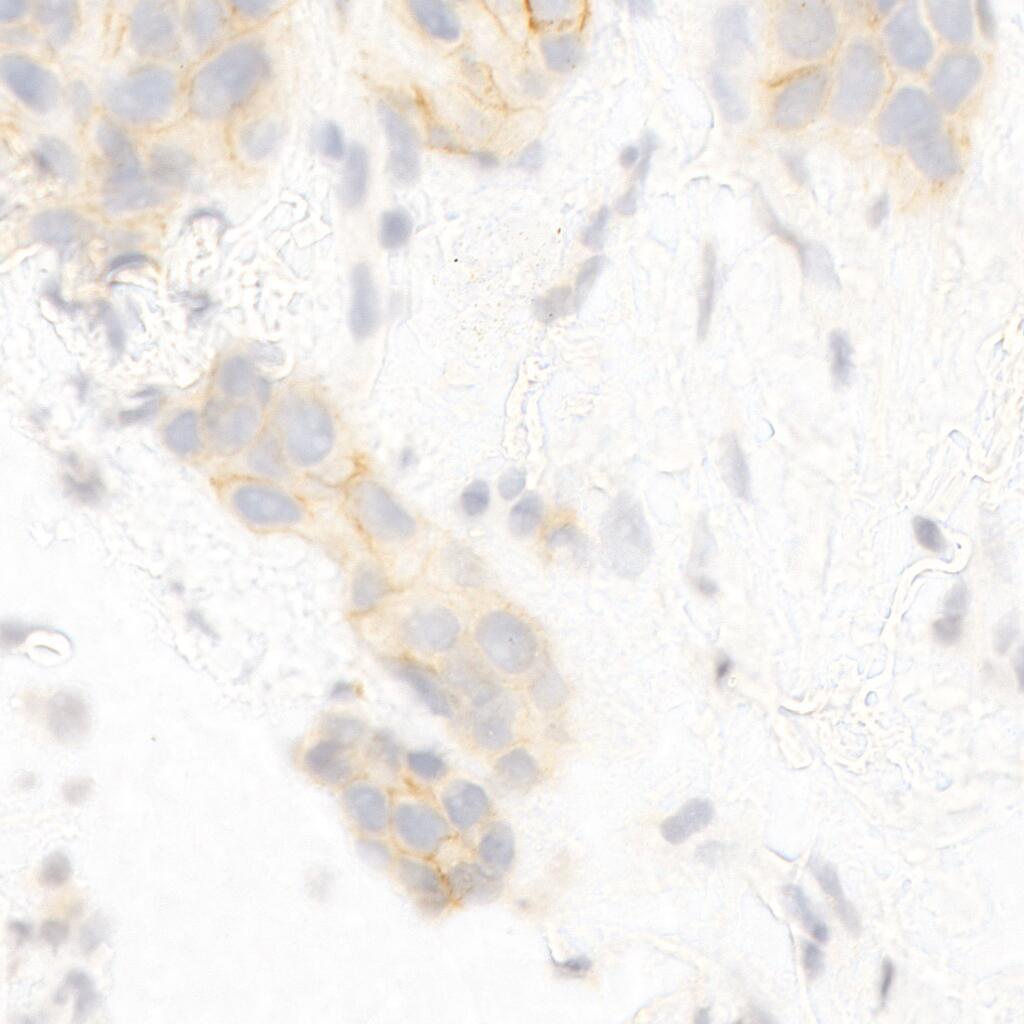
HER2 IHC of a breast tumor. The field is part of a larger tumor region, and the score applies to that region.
HER2 score of the region: 1+
Interpretation: negative